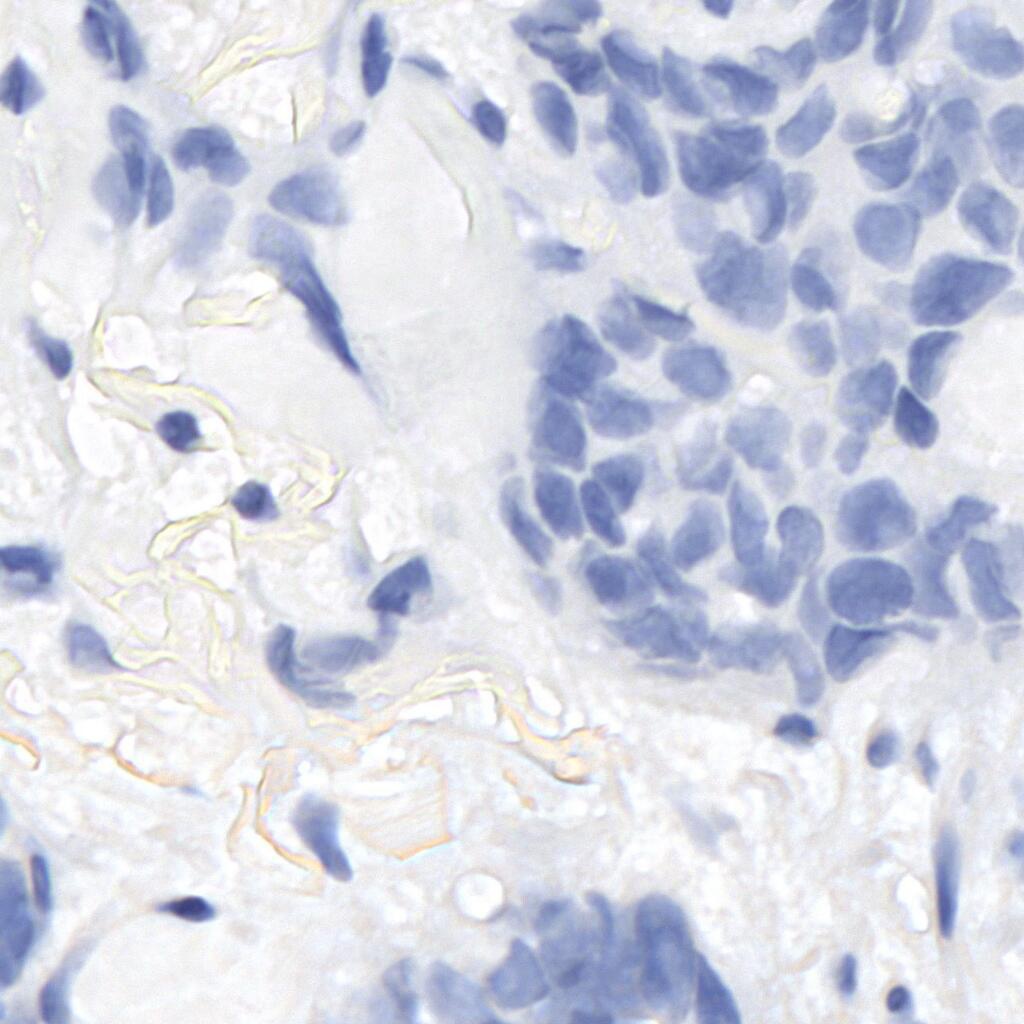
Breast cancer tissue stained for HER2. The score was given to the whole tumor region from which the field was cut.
The region scores 0, which is negative.